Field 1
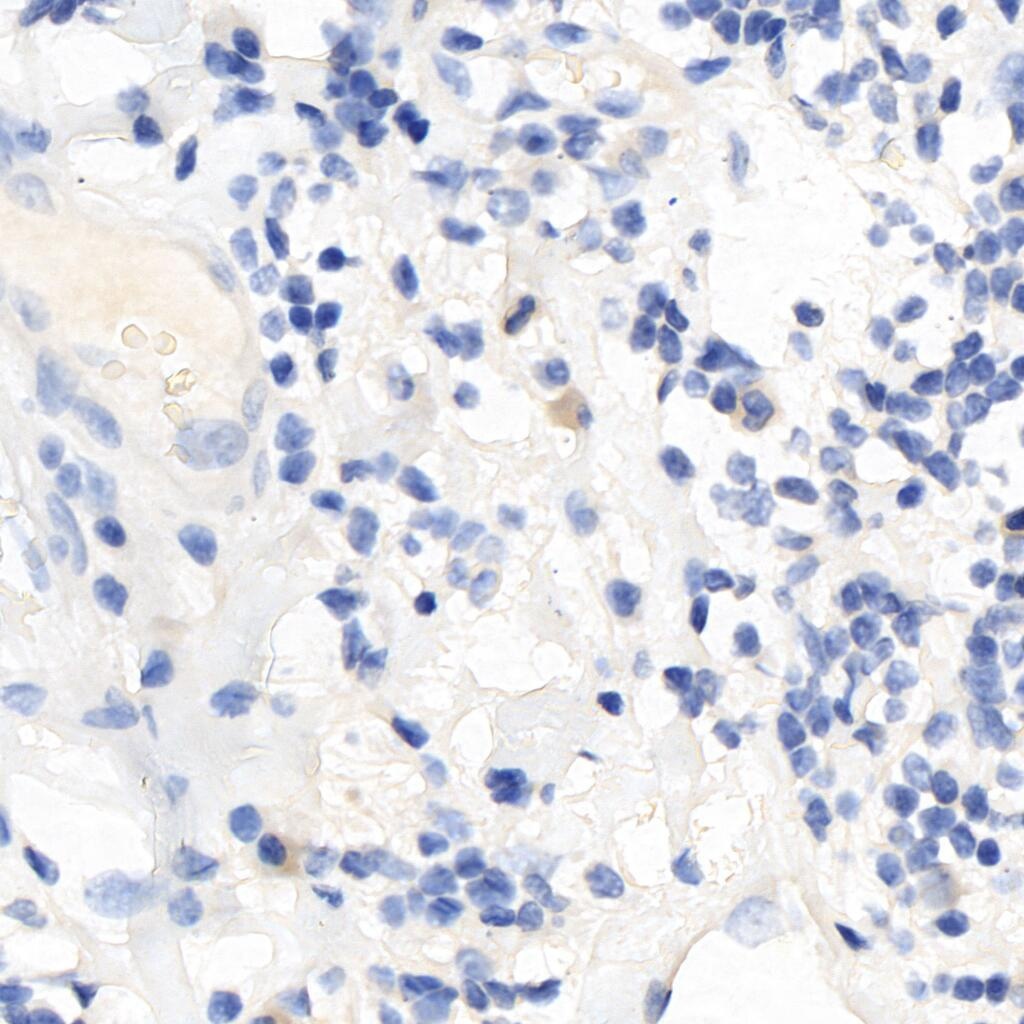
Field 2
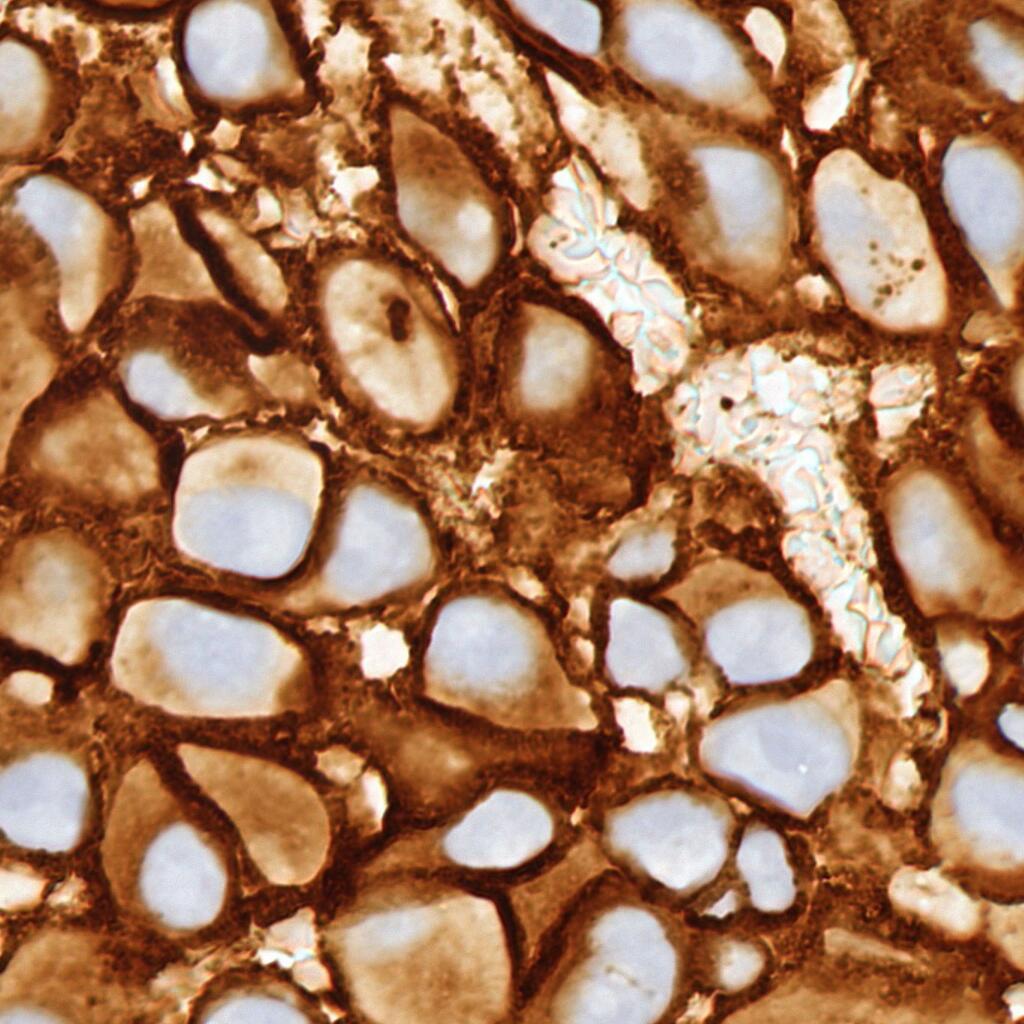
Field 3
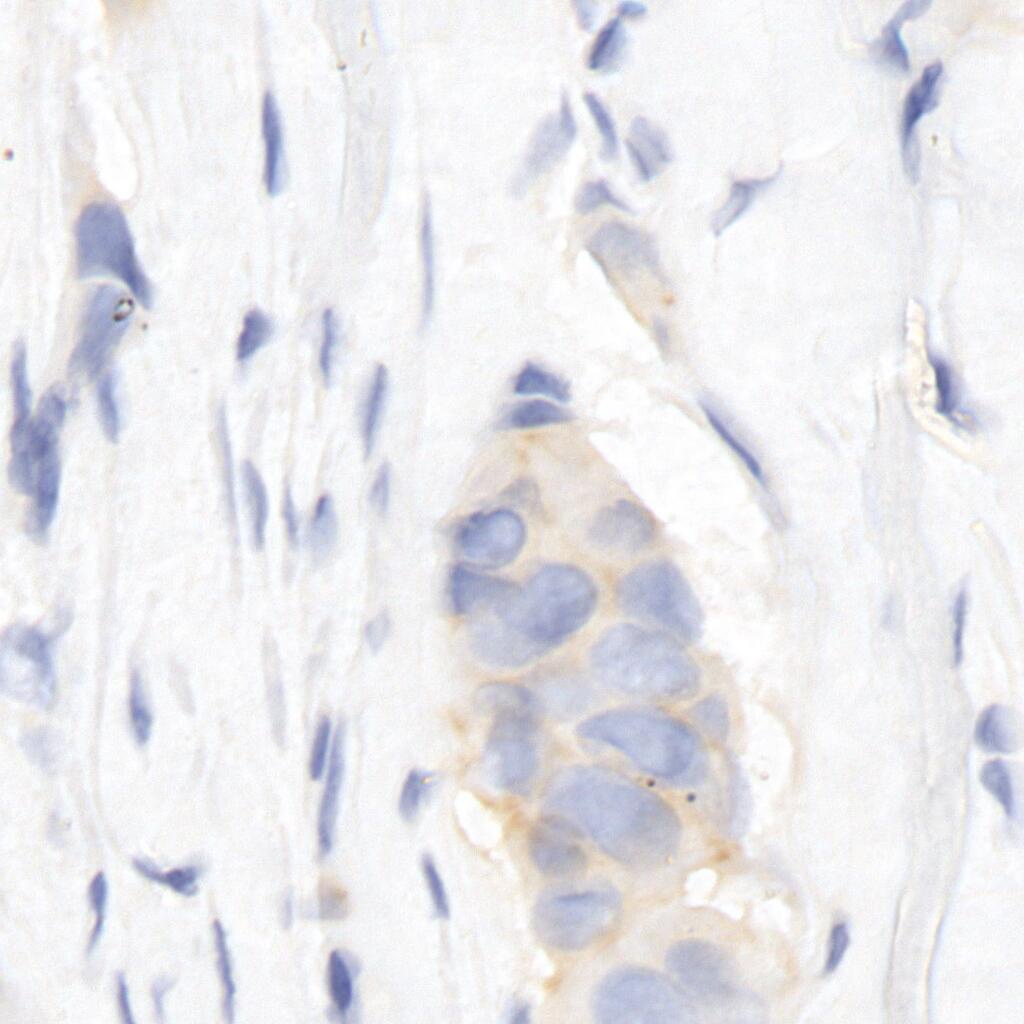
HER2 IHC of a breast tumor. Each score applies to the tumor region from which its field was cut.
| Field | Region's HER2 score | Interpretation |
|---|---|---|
| 1 | 0 | negative |
| 2 | 3+ | positive |
| 3 | 1+ | negative |